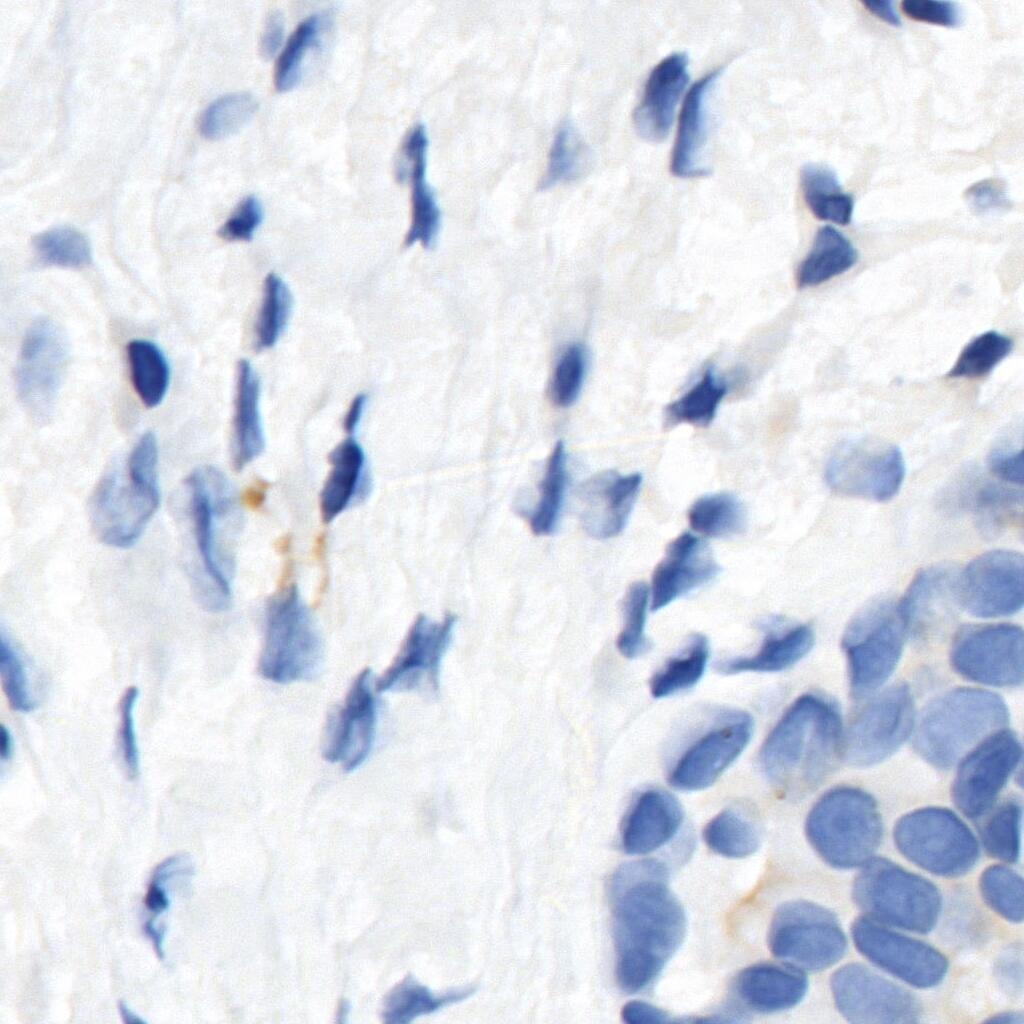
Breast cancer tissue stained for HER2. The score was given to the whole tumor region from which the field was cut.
IHC score of the tumor region: 0
Interpretation: negative